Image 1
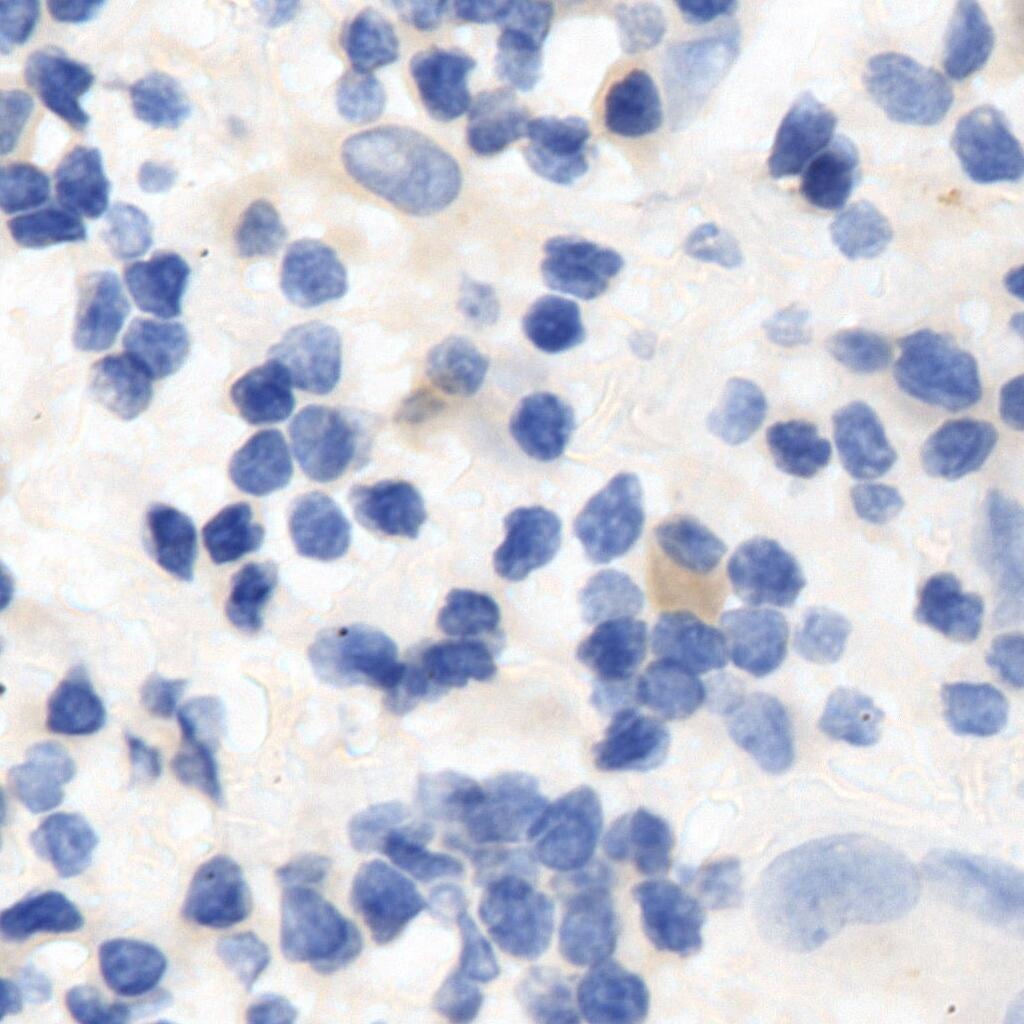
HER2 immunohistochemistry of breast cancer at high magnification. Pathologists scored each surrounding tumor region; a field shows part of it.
{"region_her2_ihc_score": "0", "interpretation": "negative"}
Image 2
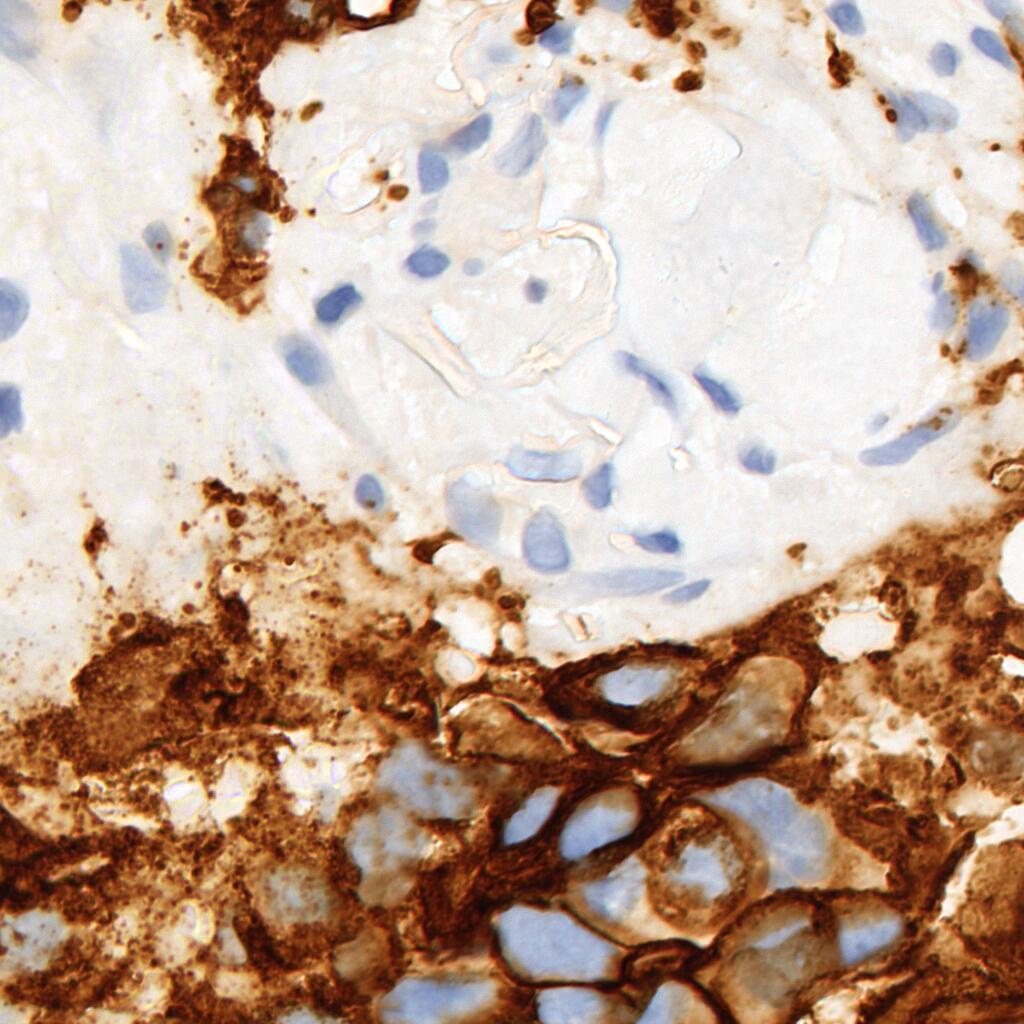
{"region_her2_score": "3+", "interpretation": "positive"}